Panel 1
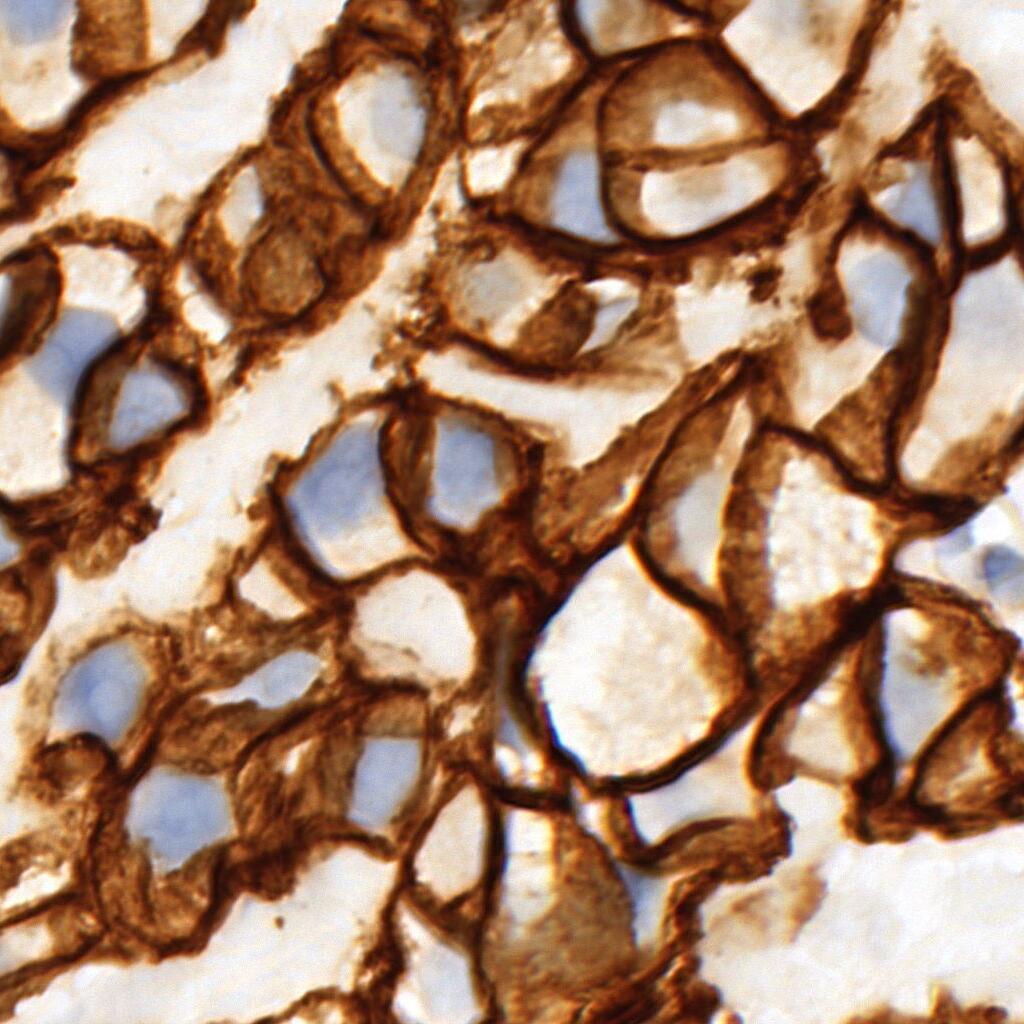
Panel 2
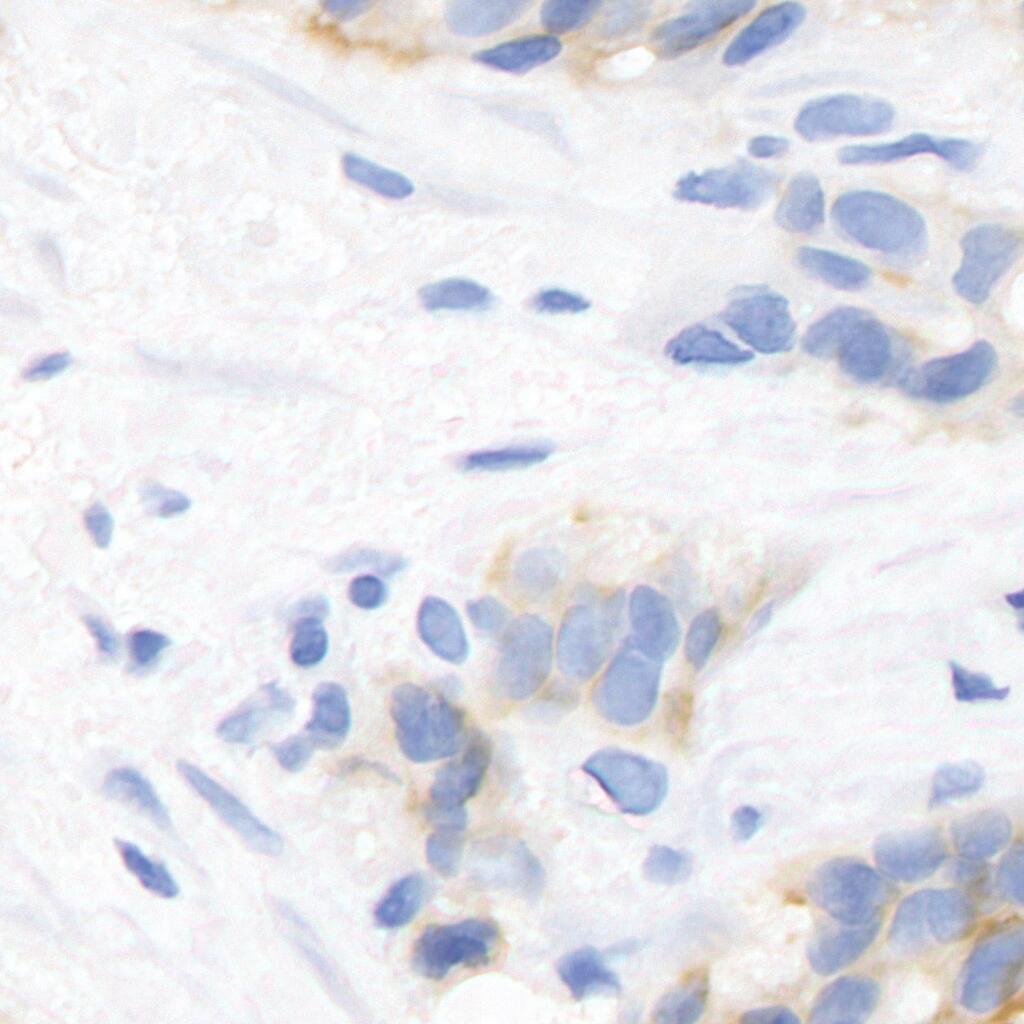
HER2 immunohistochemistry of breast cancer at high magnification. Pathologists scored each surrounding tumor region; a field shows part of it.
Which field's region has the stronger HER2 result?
The region of Panel 1 (3+) scores higher than the region of Panel 2 (1+).
Panel 1: positive.
Panel 2: negative.